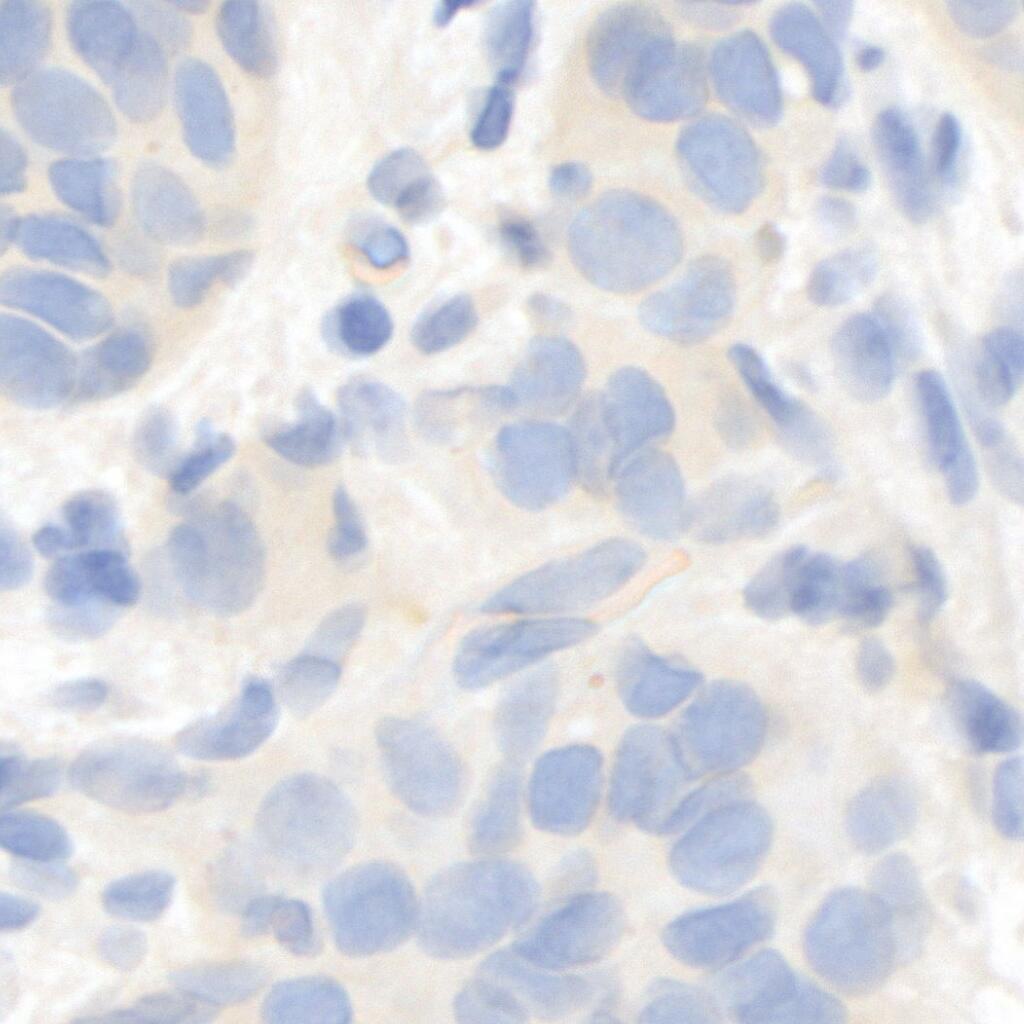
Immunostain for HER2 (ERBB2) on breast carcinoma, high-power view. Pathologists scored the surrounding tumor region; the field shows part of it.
{"region_her2_score": "0", "interpretation": "negative"}